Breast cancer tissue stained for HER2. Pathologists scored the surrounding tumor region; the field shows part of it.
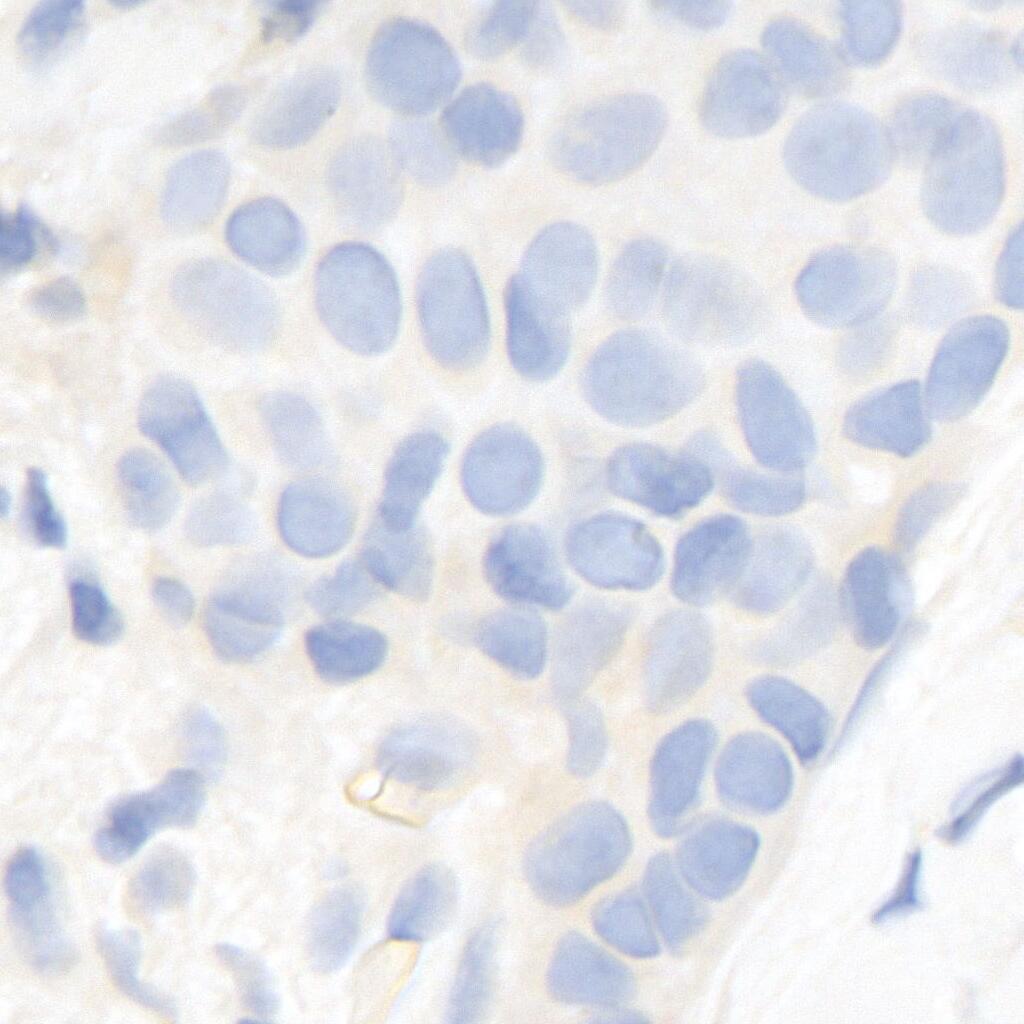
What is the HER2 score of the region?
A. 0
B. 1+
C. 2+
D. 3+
A. 0